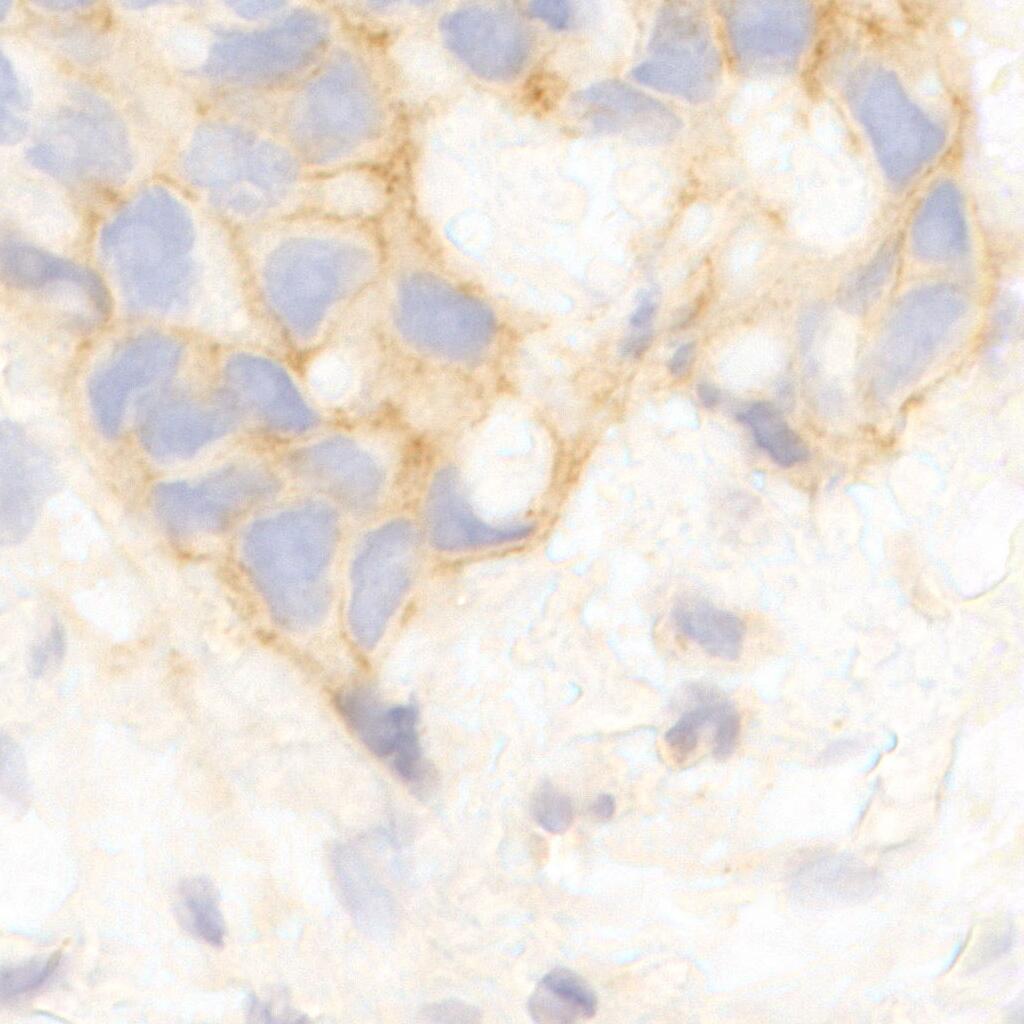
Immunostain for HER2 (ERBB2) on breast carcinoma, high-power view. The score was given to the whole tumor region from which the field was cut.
The region scores 1+, which is negative.